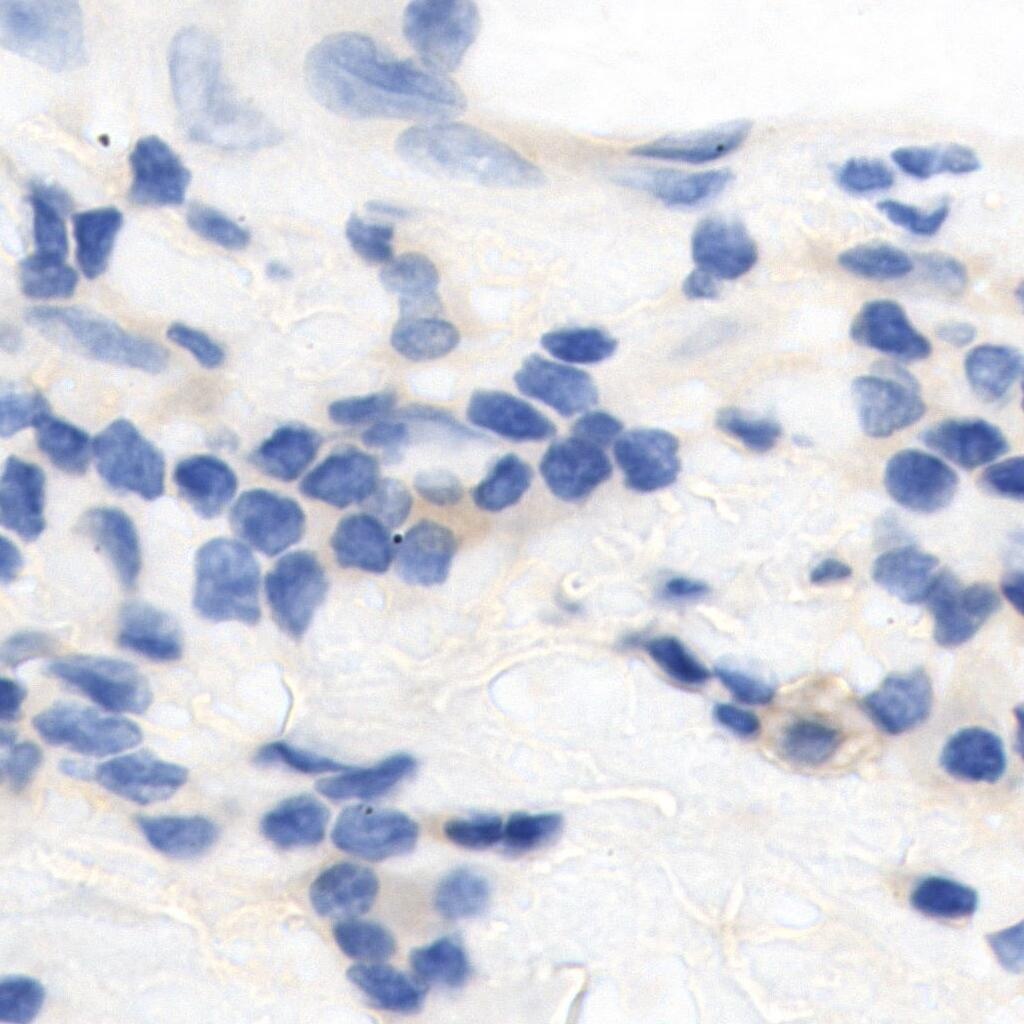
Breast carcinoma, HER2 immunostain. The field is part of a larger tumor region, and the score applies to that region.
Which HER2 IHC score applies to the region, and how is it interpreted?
The region is negative for HER2 by immunohistochemistry (score 0). A patient's HER2 score is read over the whole tumor, not one field.